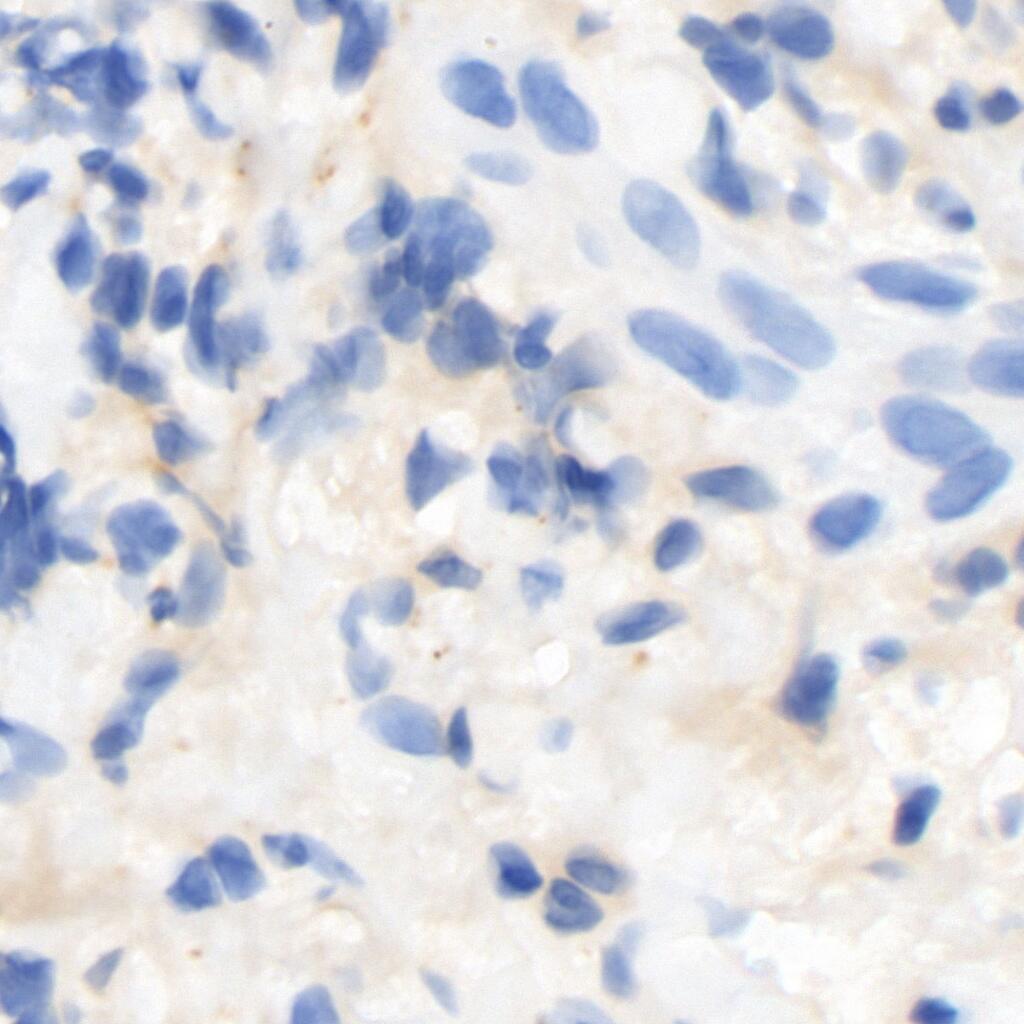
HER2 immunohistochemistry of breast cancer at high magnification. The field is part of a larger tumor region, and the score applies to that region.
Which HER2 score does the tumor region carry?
Region's HER2 IHC score: 0 (negative).